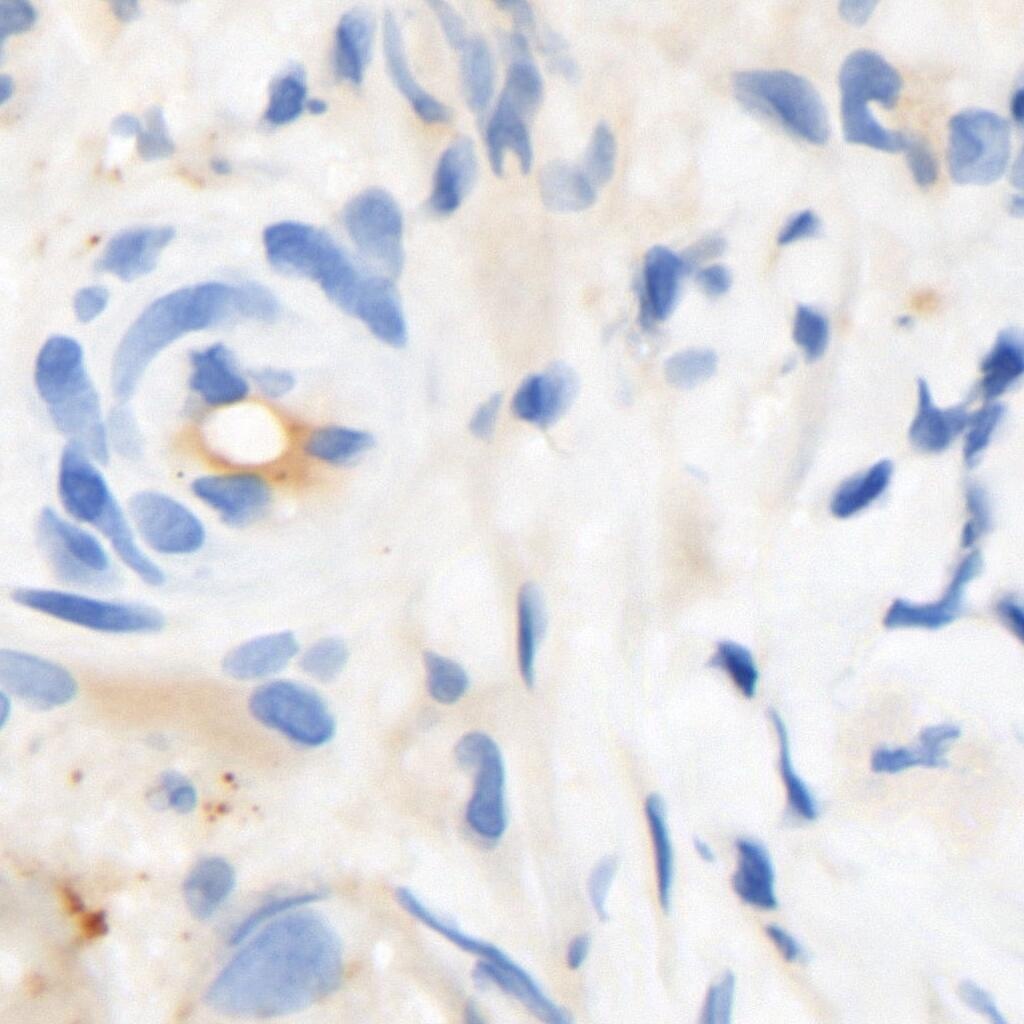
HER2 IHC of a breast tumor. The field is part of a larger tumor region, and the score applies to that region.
HER2 score of the region: 0, negative.